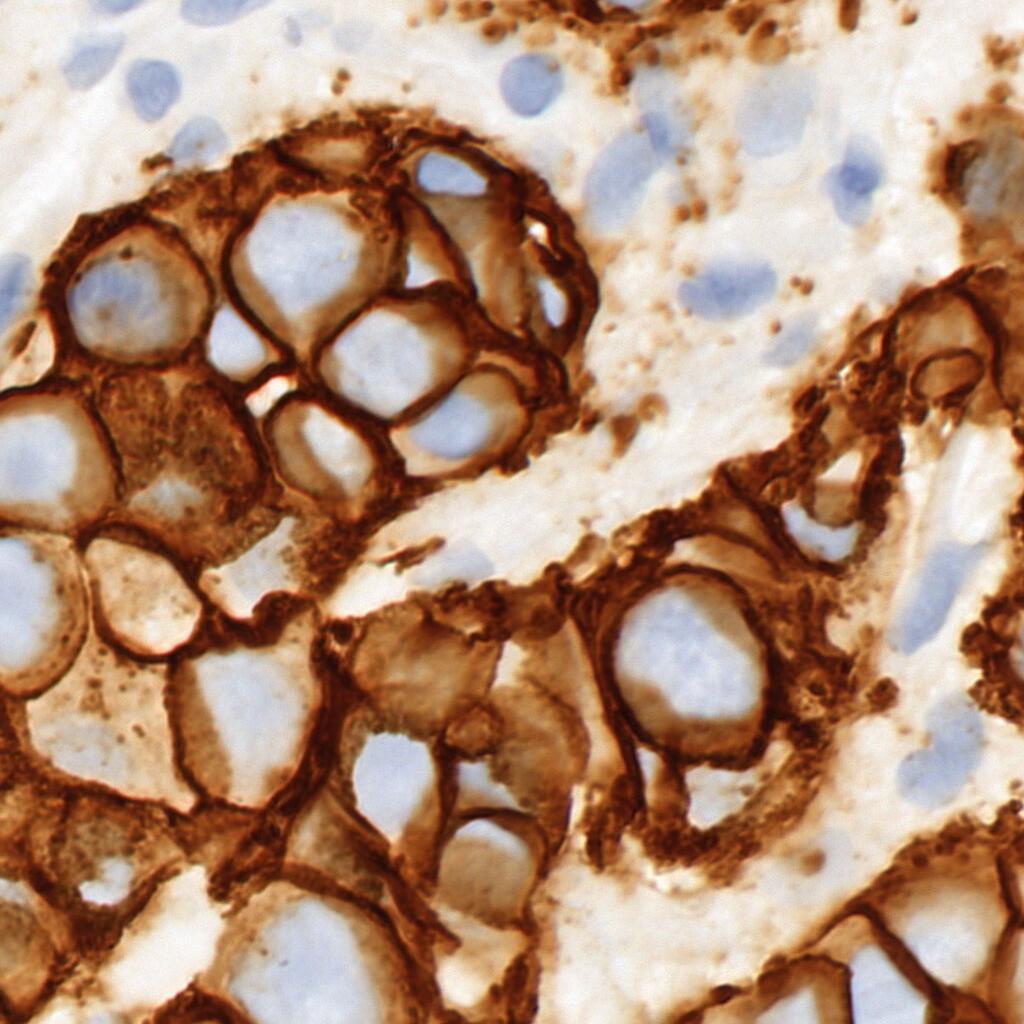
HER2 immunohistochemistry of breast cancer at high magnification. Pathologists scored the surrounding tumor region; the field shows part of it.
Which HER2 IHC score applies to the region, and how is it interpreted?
The region scores 3+, a score defined as intense, complete circumferential membrane staining in over 10% of tumor cells. The result is positive.